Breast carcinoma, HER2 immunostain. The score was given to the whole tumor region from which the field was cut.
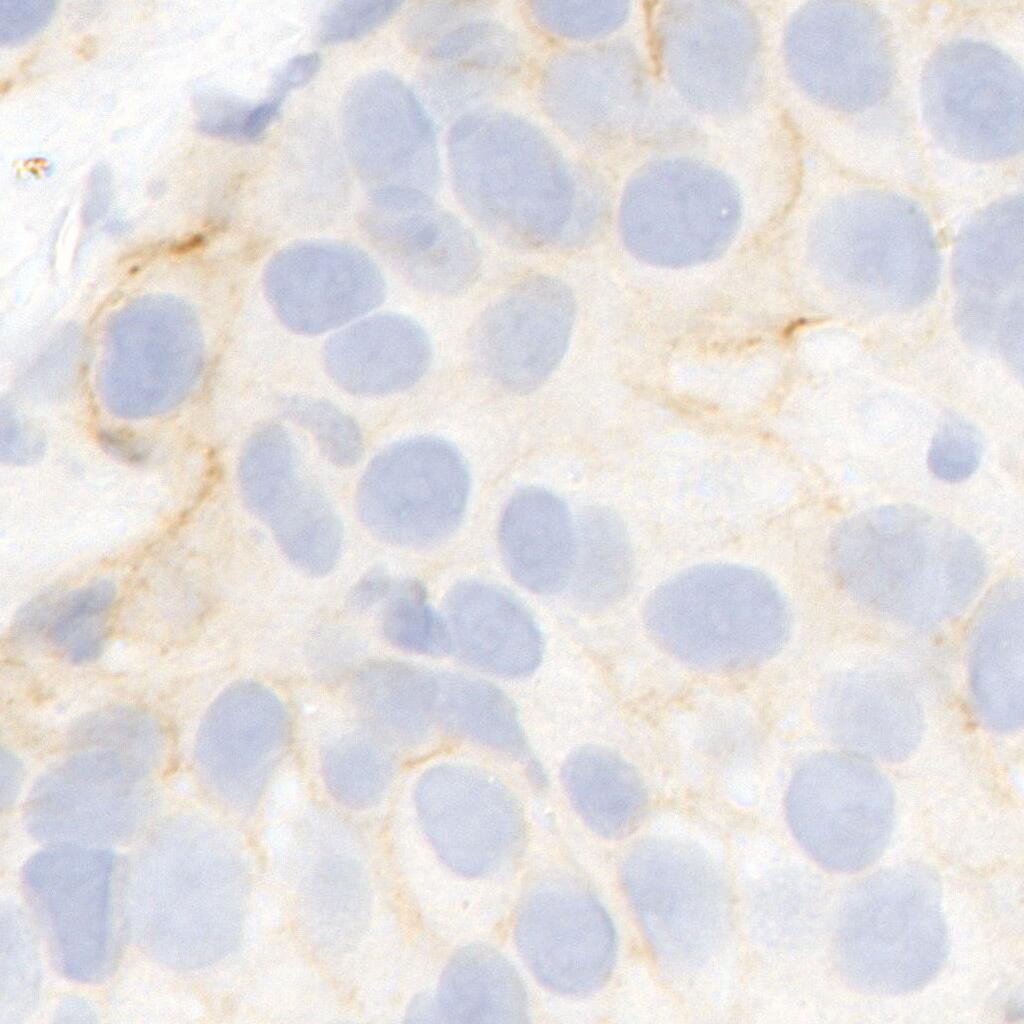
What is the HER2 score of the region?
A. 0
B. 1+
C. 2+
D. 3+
B. 1+